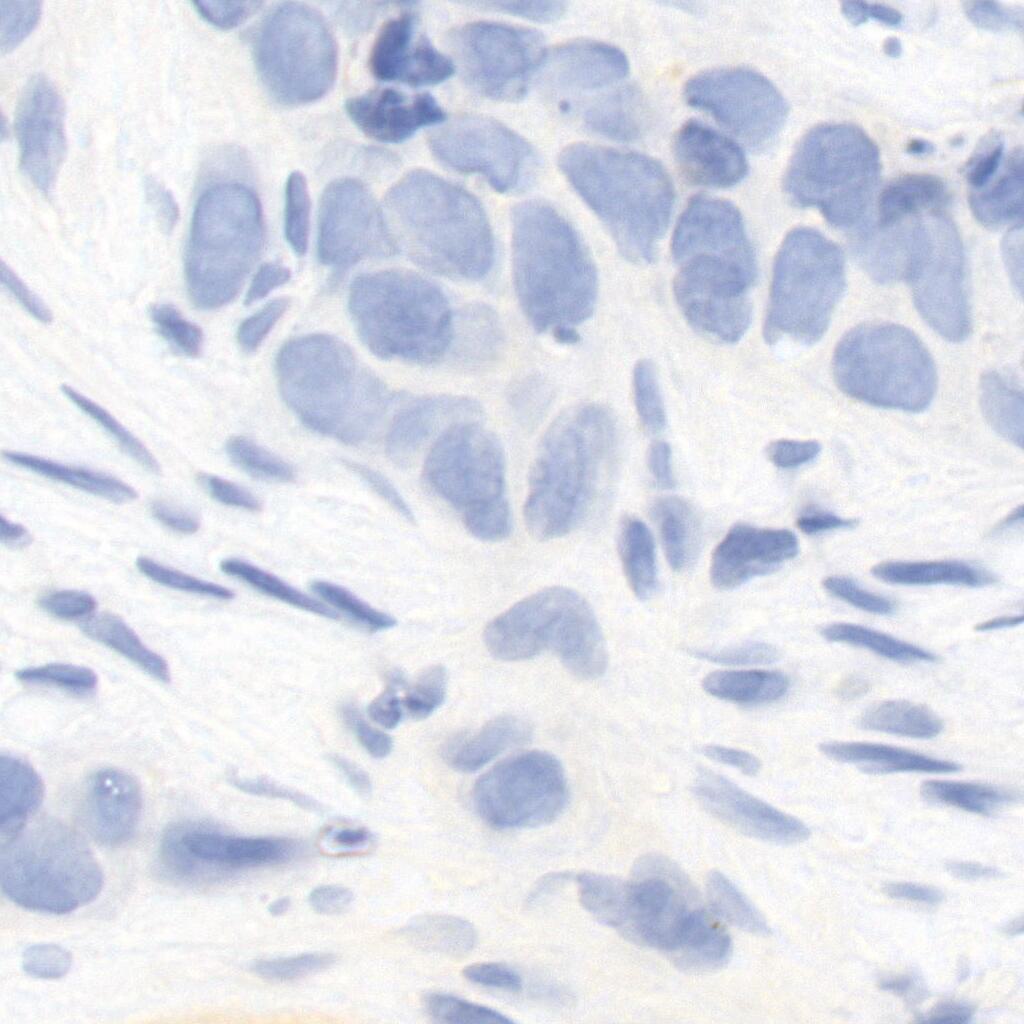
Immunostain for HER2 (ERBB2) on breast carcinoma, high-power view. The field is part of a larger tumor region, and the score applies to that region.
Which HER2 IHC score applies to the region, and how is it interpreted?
HER2 score of the region: 0 (negative).